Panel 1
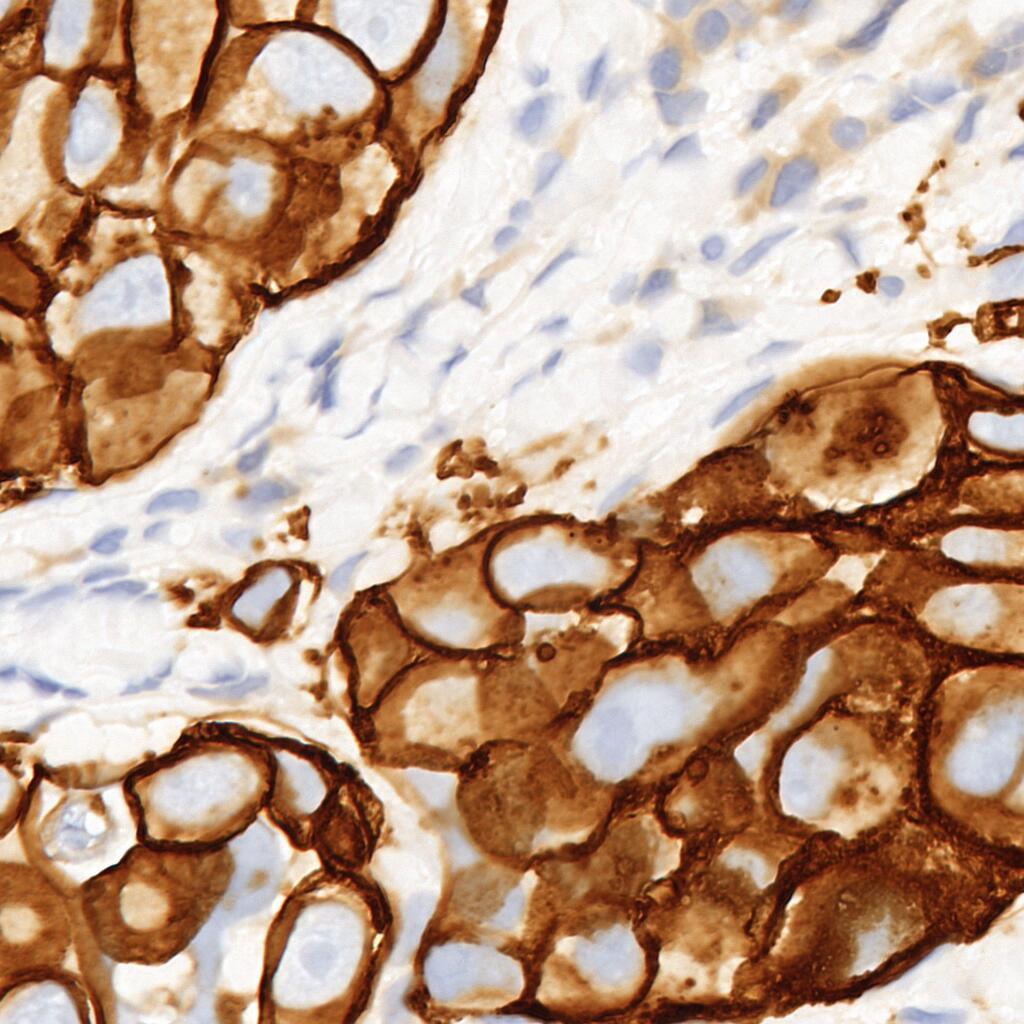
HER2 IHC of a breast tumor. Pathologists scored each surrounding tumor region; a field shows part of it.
IHC score of the tumor region: 3+ (positive).
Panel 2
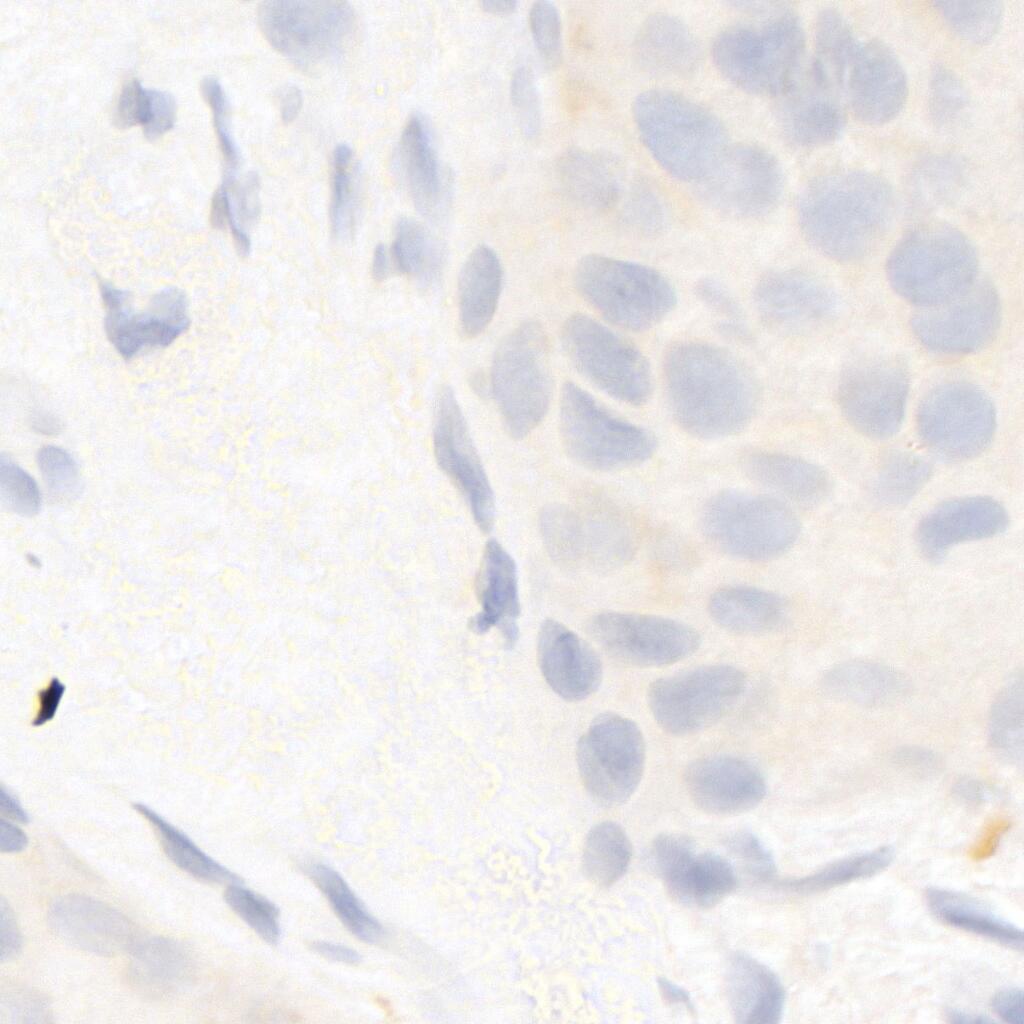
The region scores 0, which is negative.